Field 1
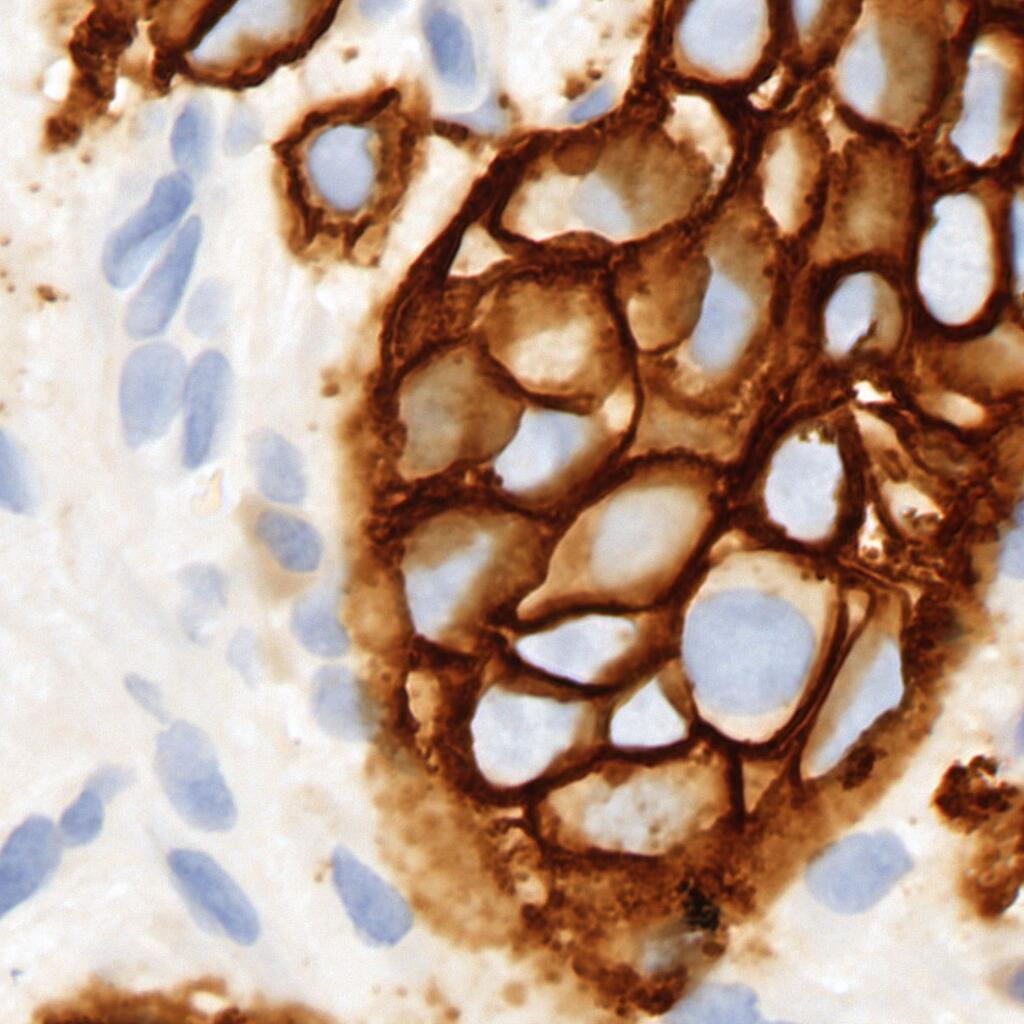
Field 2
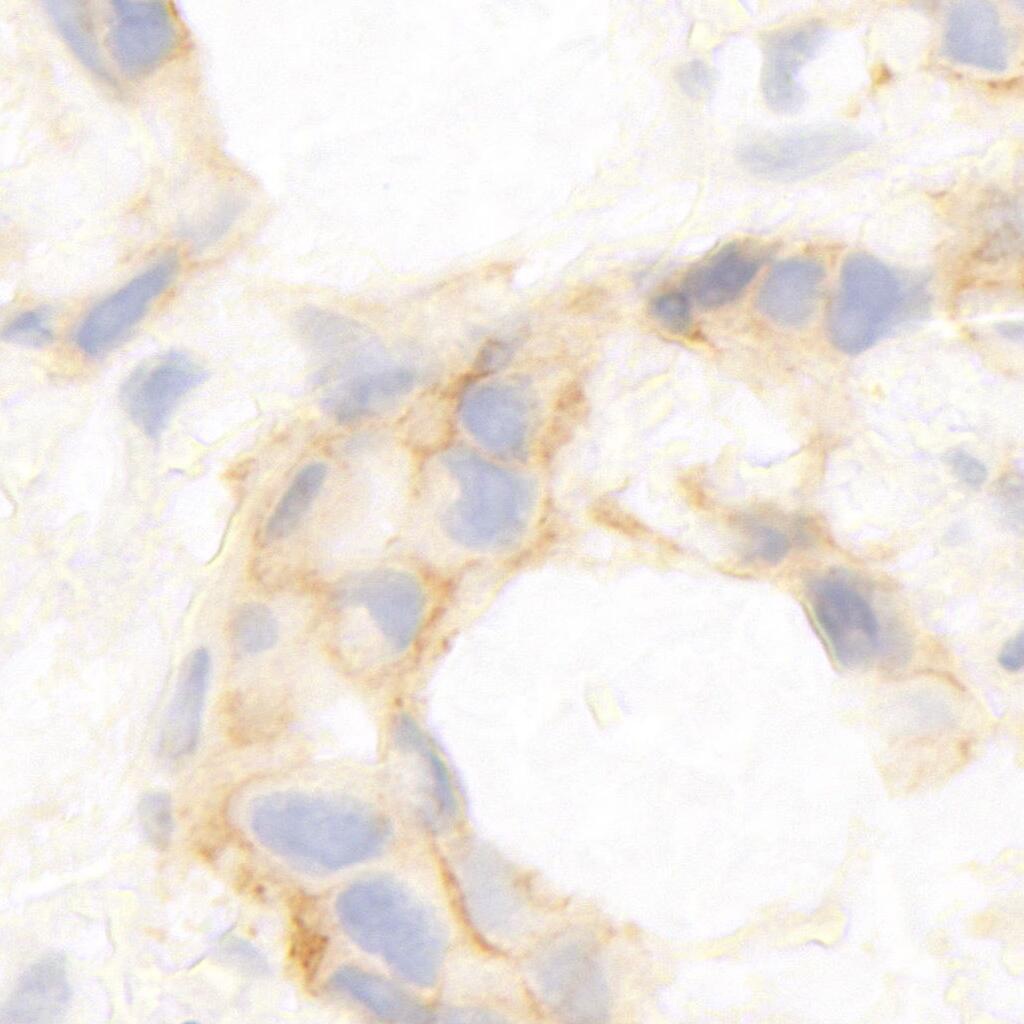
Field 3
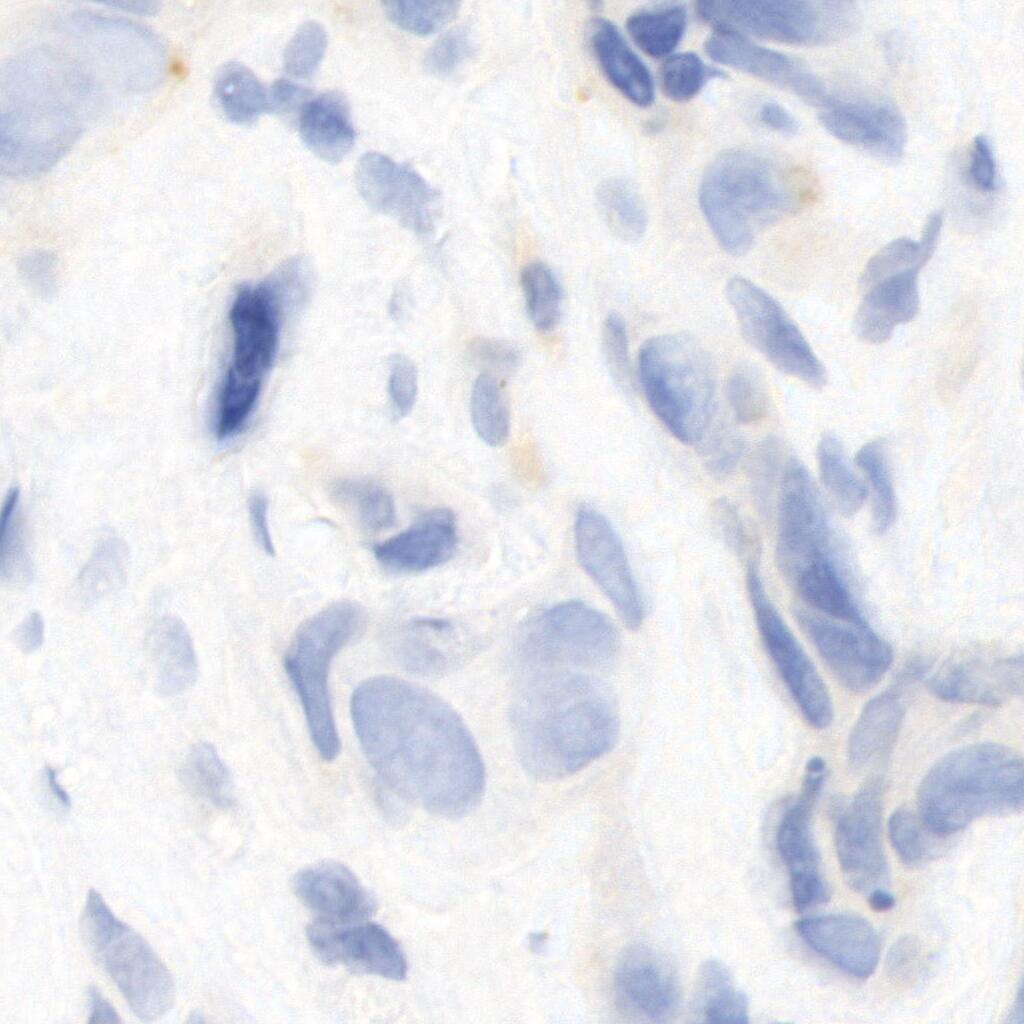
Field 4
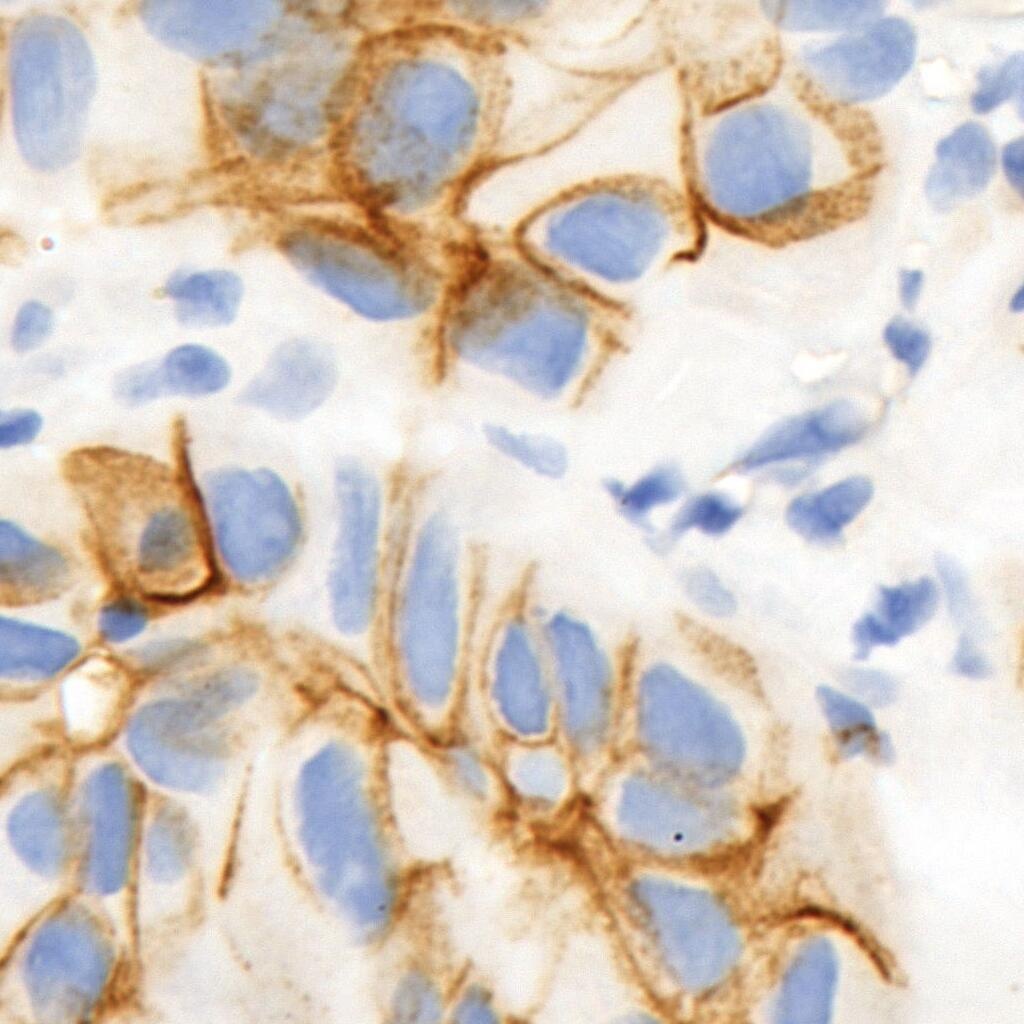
Breast cancer tissue stained for HER2.
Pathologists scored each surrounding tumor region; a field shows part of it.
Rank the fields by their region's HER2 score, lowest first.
Field 3 (0), Field 2 (1+), Field 4 (2+), Field 1 (3+).
Field 1: positive.
Field 2: negative.
Field 3: negative.
Field 4: equivocal.